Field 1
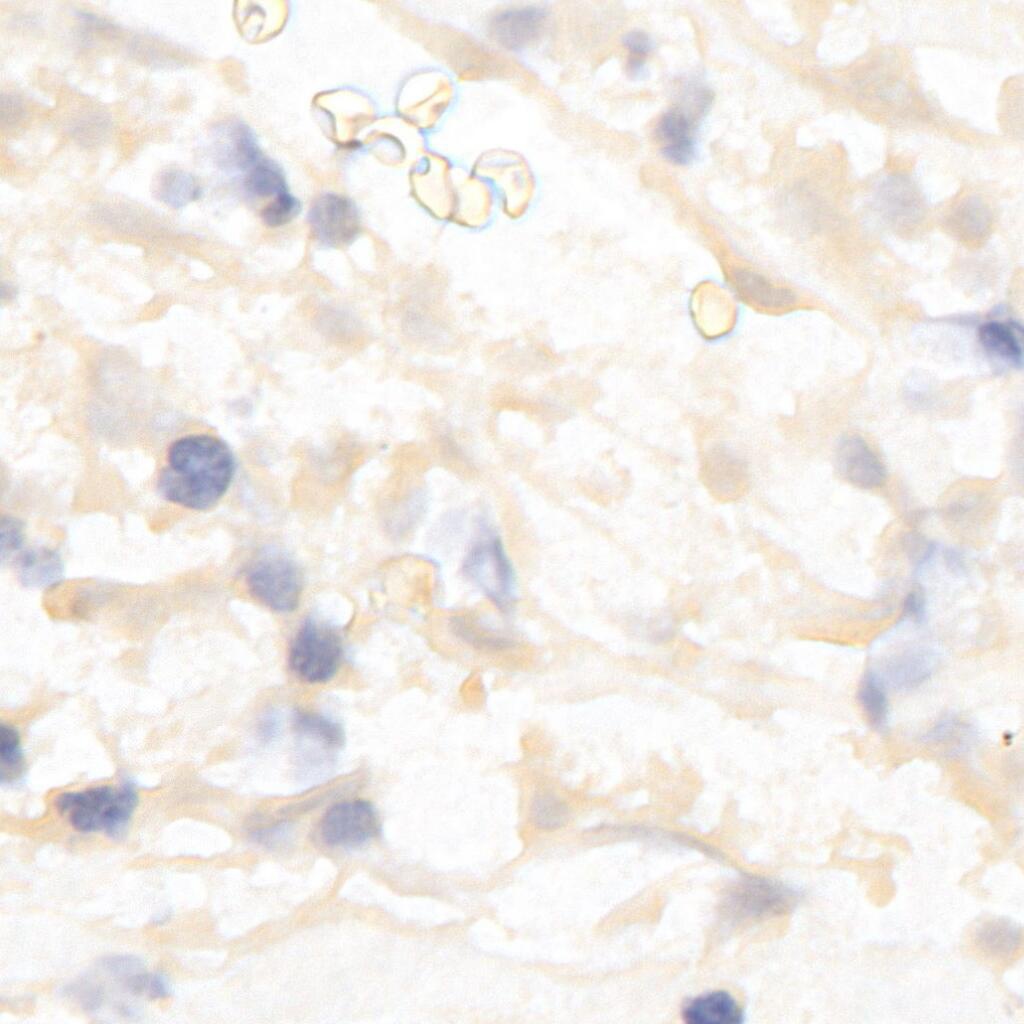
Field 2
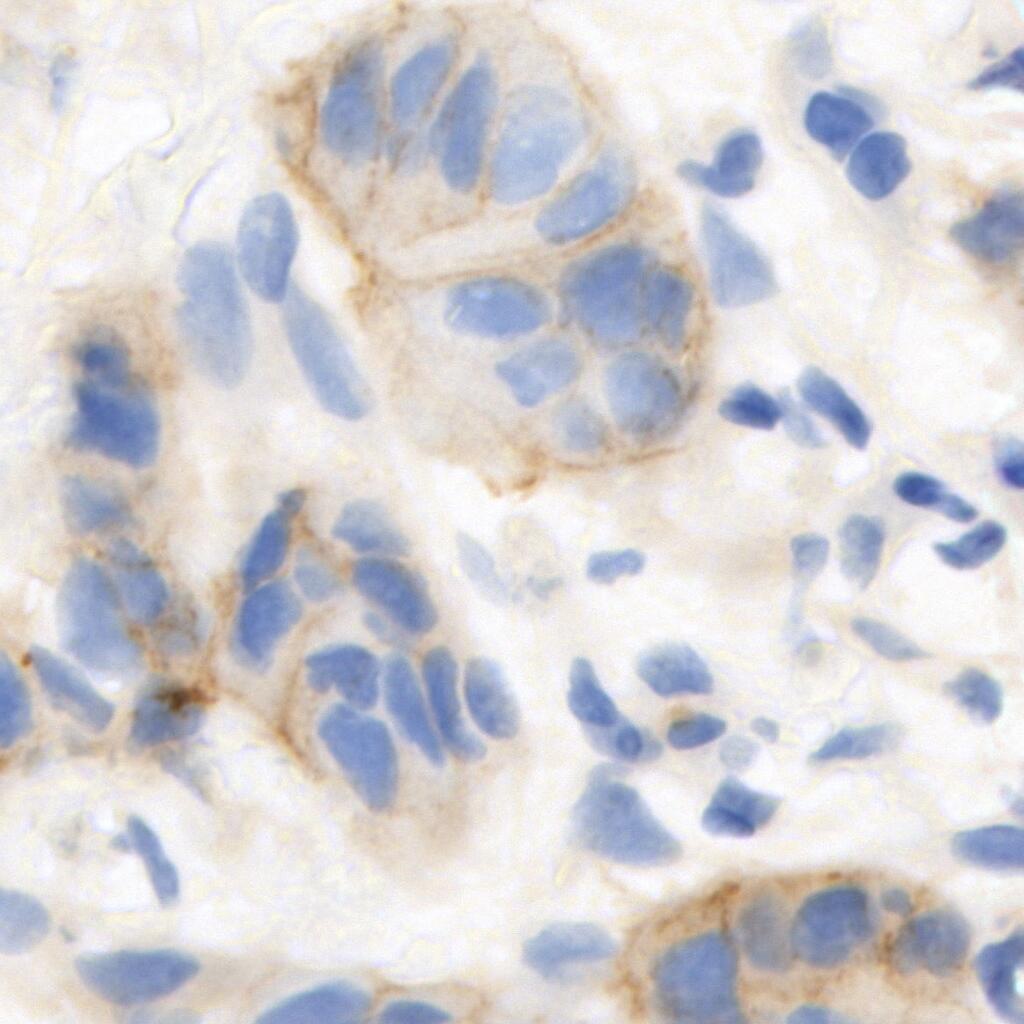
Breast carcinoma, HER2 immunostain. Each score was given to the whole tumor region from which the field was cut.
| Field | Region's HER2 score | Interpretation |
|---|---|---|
| 1 | 0 | negative |
| 2 | 1+ | negative |